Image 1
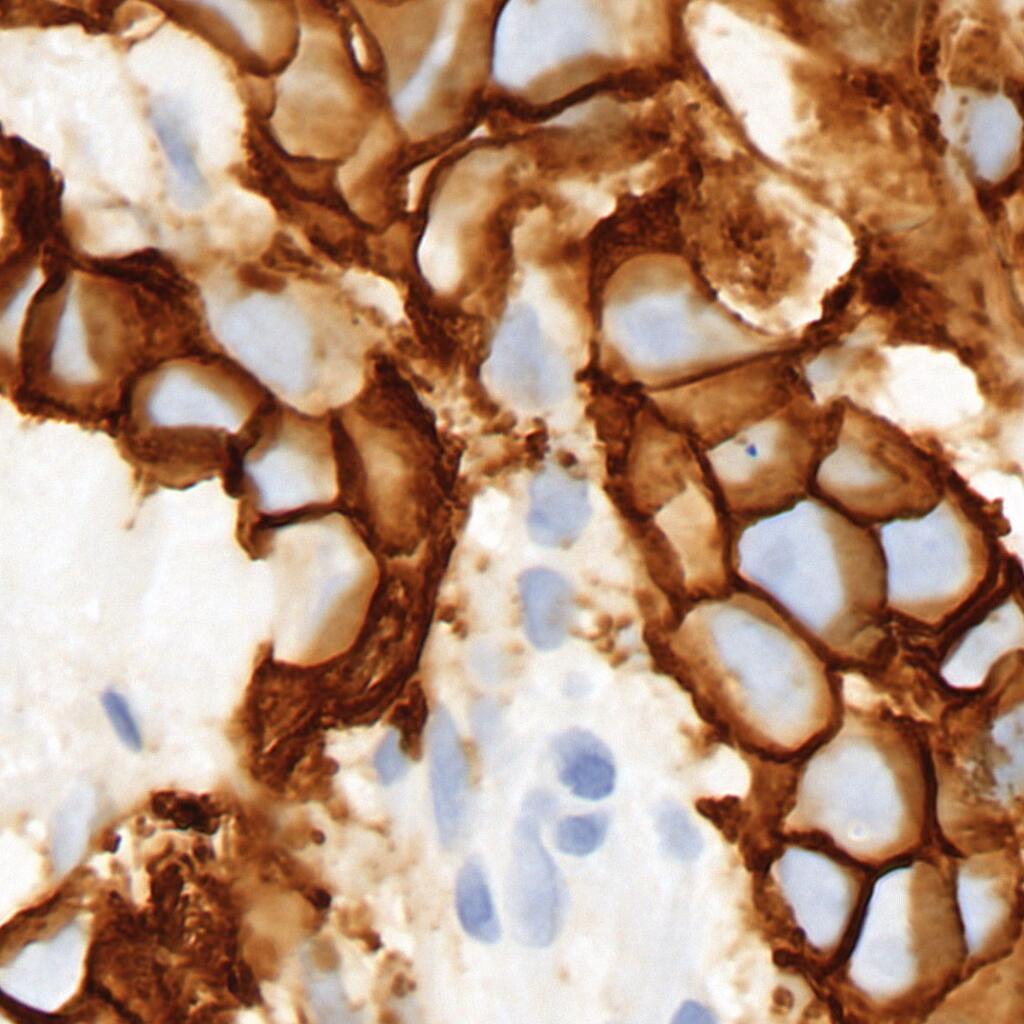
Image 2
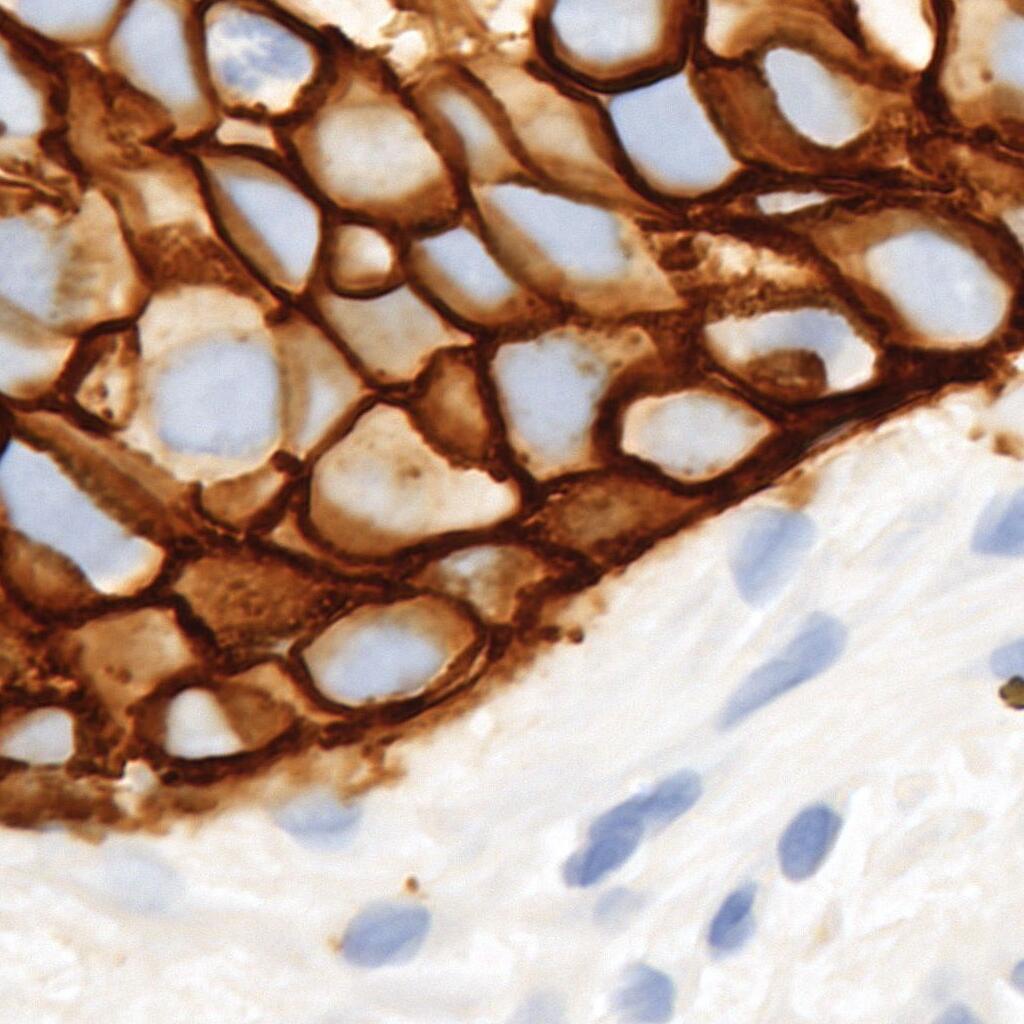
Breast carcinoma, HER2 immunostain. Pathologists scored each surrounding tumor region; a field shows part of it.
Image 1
{"region_her2_score": "3+", "interpretation": "positive"}
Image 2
{"region_her2_ihc_score": "3+", "interpretation": "positive"}